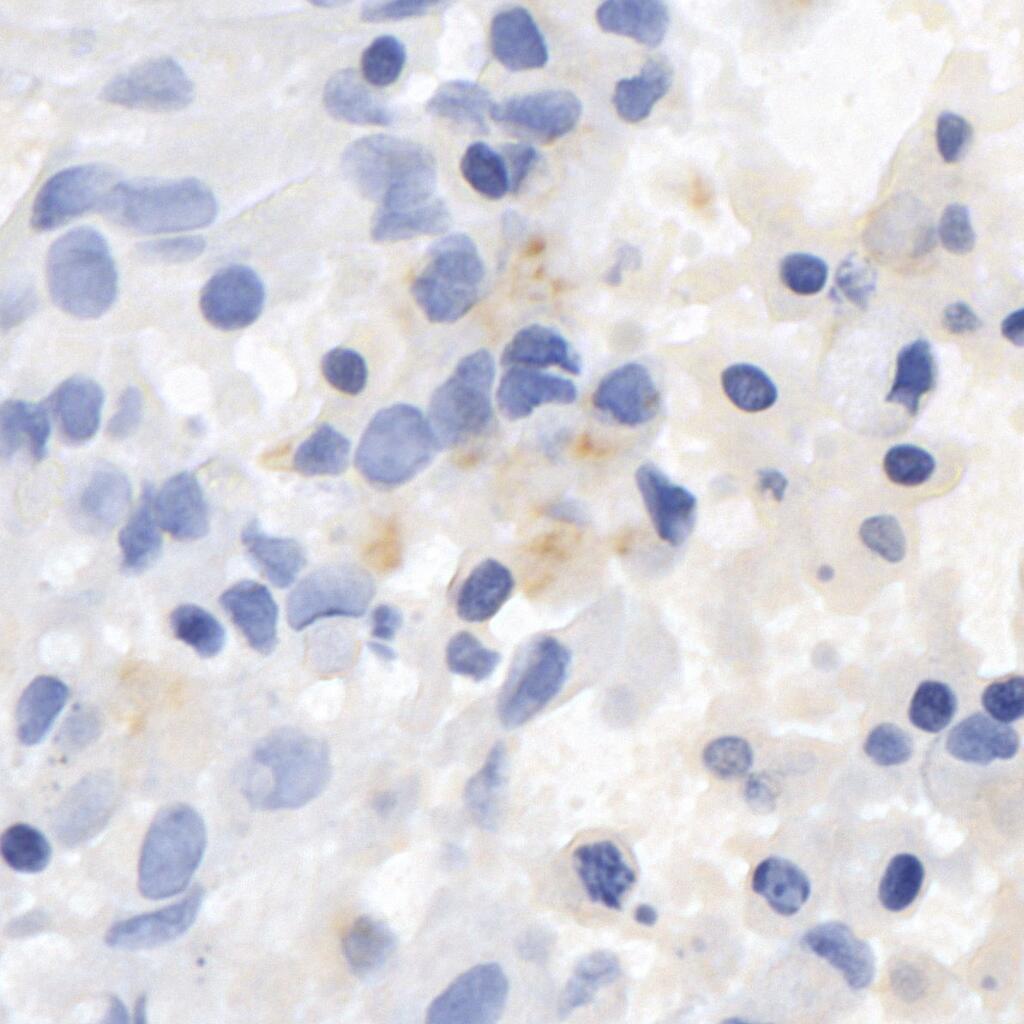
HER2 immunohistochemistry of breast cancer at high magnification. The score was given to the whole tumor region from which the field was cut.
IHC score of the tumor region: 0, negative.